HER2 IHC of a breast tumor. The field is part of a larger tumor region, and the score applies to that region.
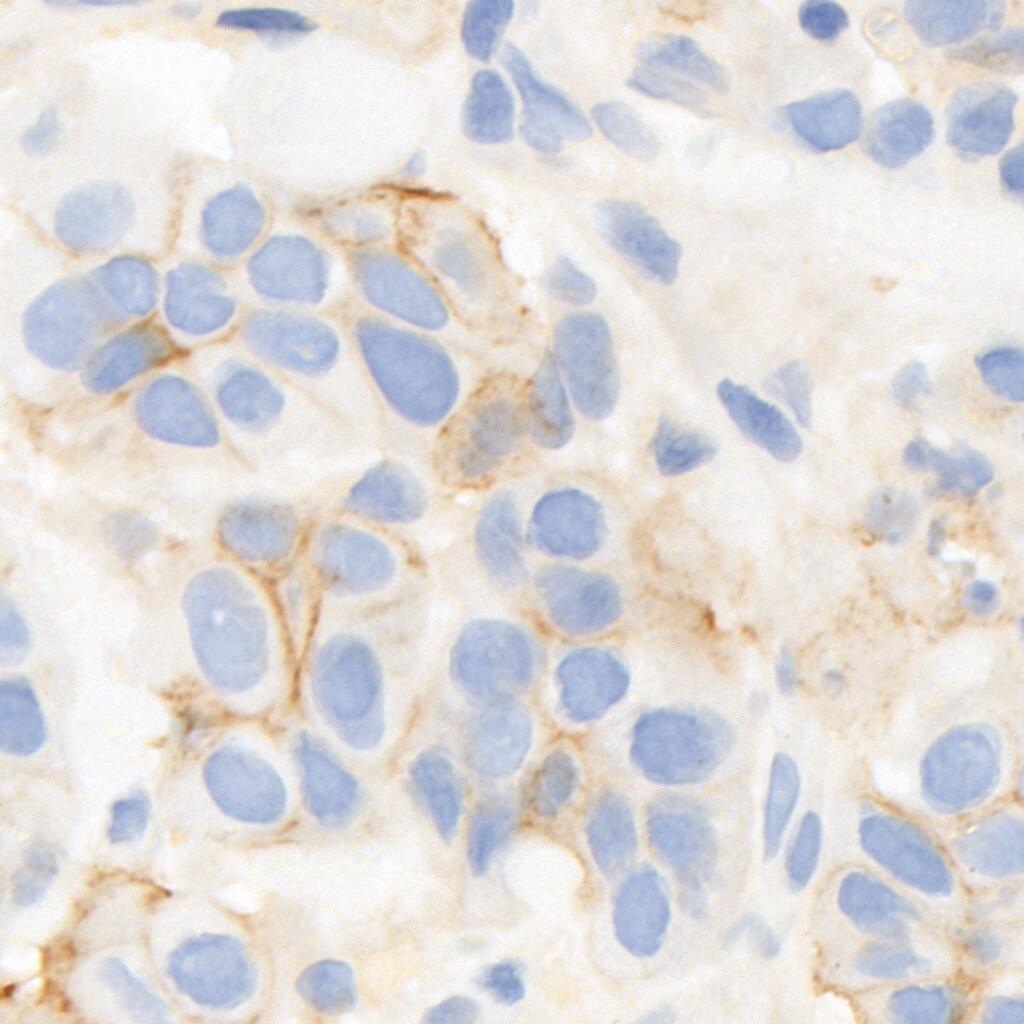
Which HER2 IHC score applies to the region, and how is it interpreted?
The region scores 1+, which is negative.